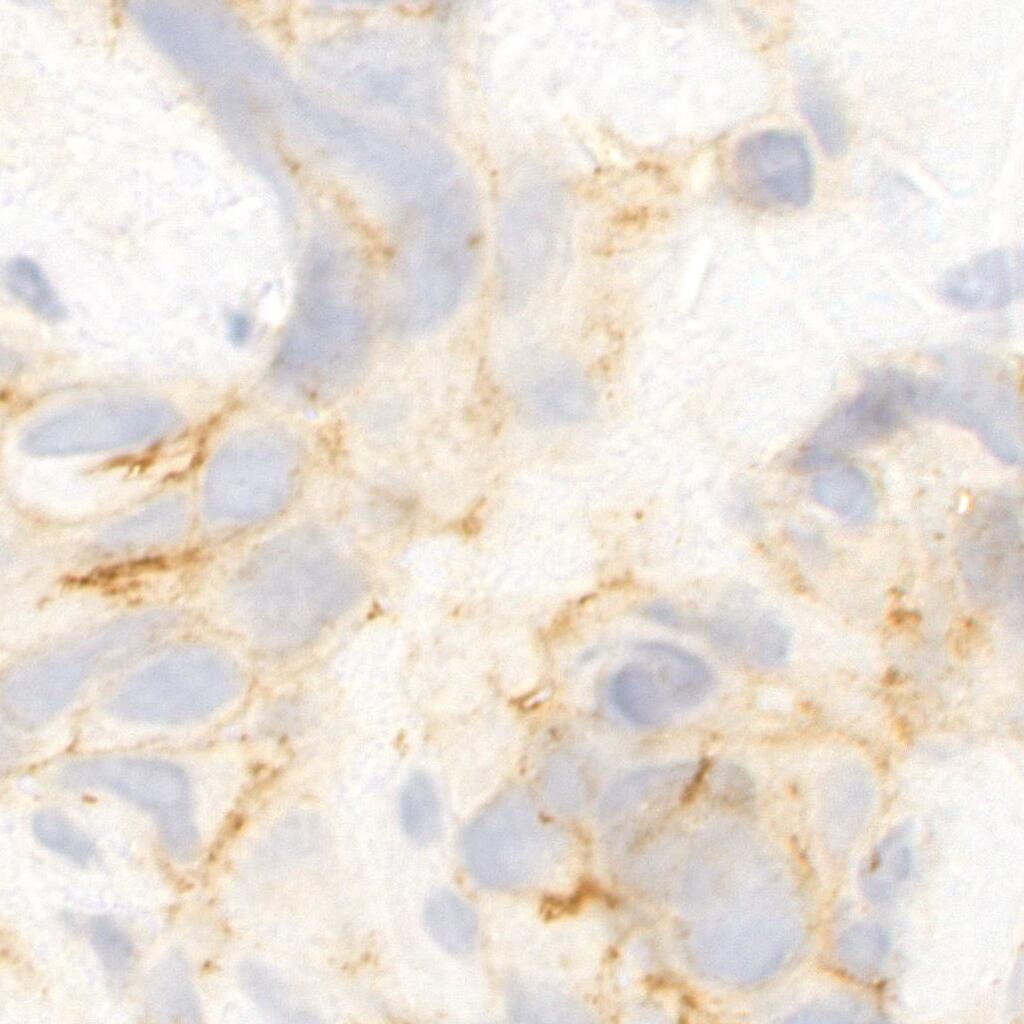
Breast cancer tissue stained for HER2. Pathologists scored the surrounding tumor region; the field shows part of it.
The region scores 1+, a score defined as faint or weak, incomplete membrane staining. The result is negative.